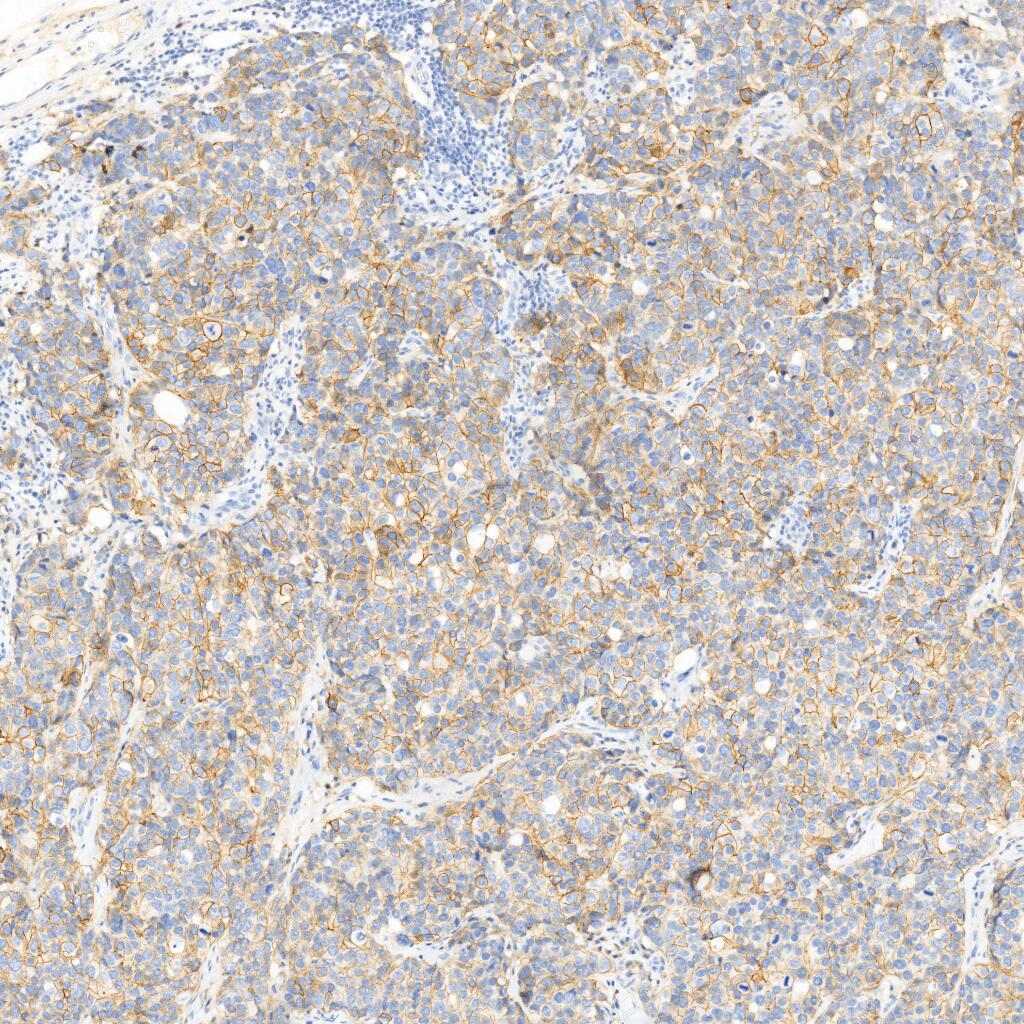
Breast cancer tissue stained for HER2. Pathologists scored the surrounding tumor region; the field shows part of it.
{"region_her2_ihc_score": "2+", "interpretation": "equivocal"}